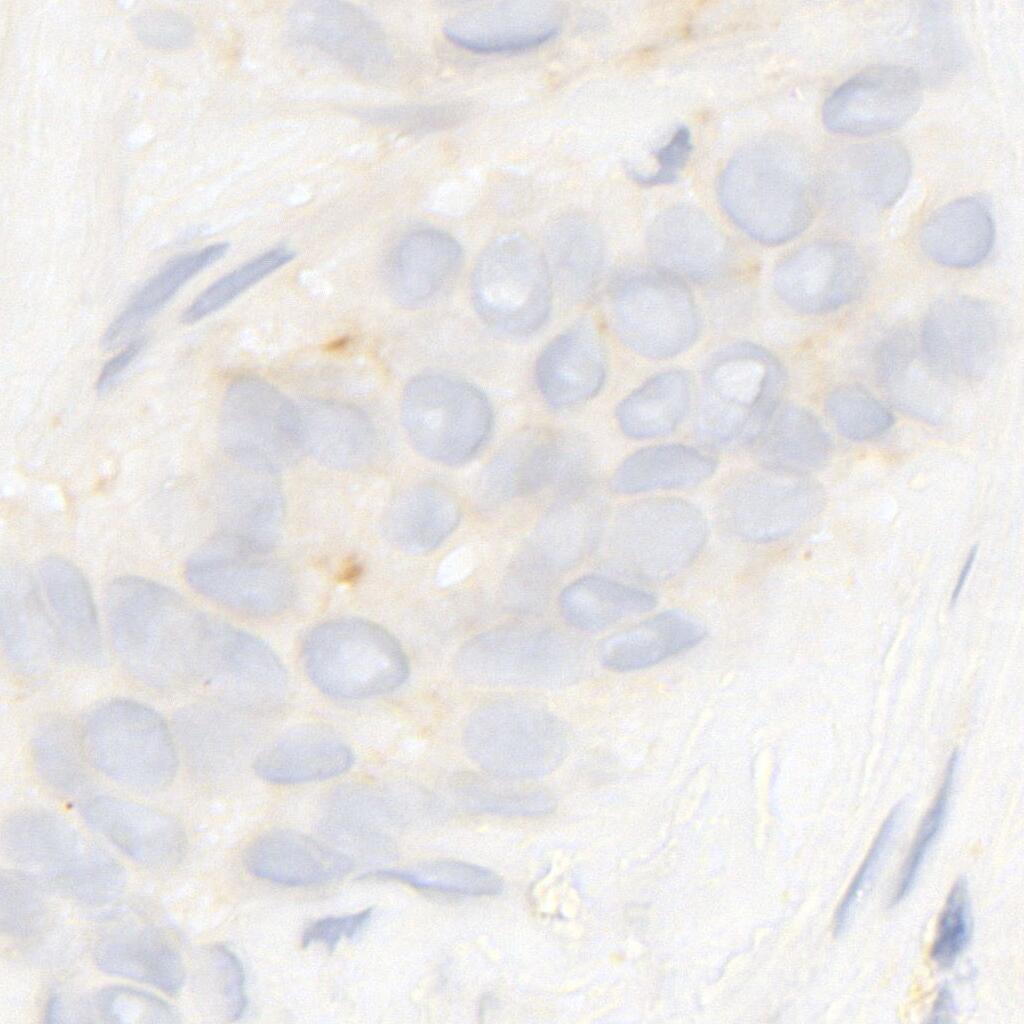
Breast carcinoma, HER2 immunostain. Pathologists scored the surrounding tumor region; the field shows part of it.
Region's HER2 IHC score: 0
Interpretation: negative